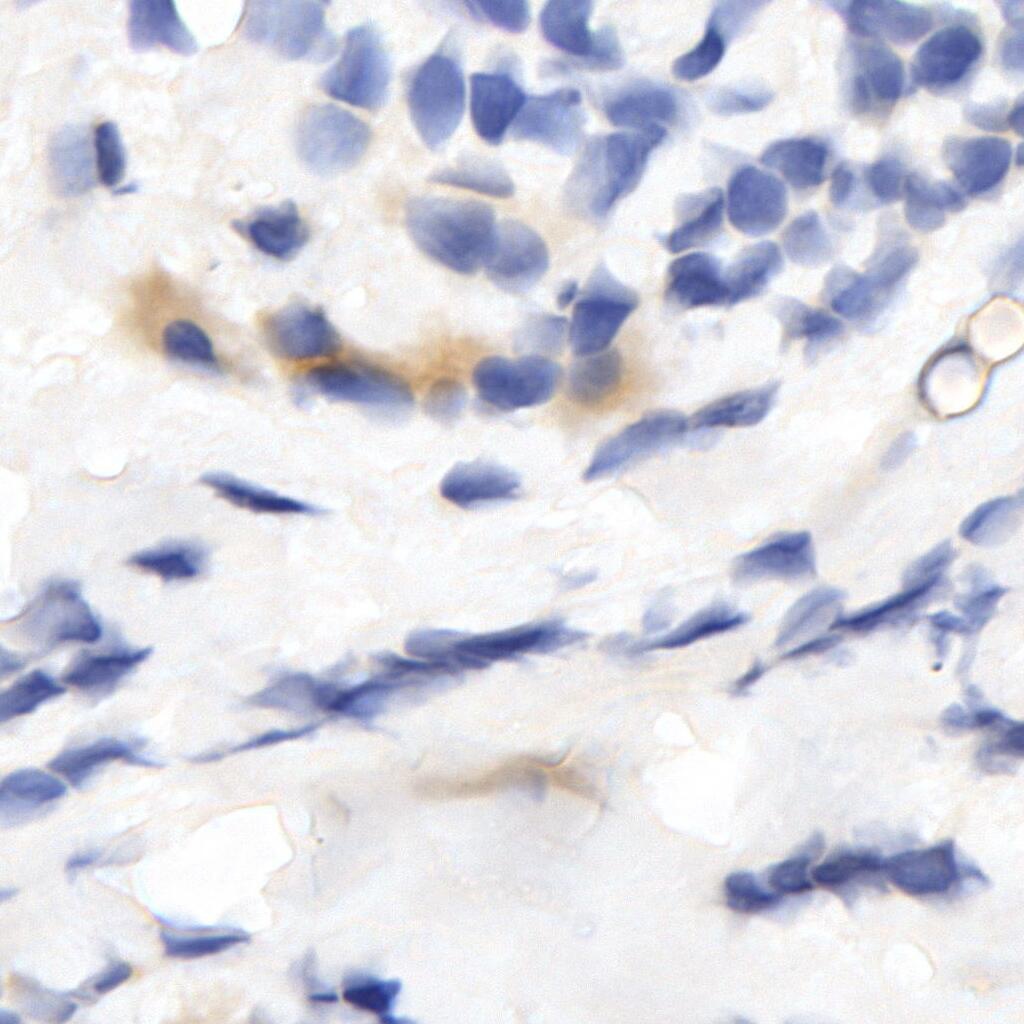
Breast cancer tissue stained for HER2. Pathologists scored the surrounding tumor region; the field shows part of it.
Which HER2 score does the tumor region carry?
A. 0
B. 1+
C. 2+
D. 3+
A. 0